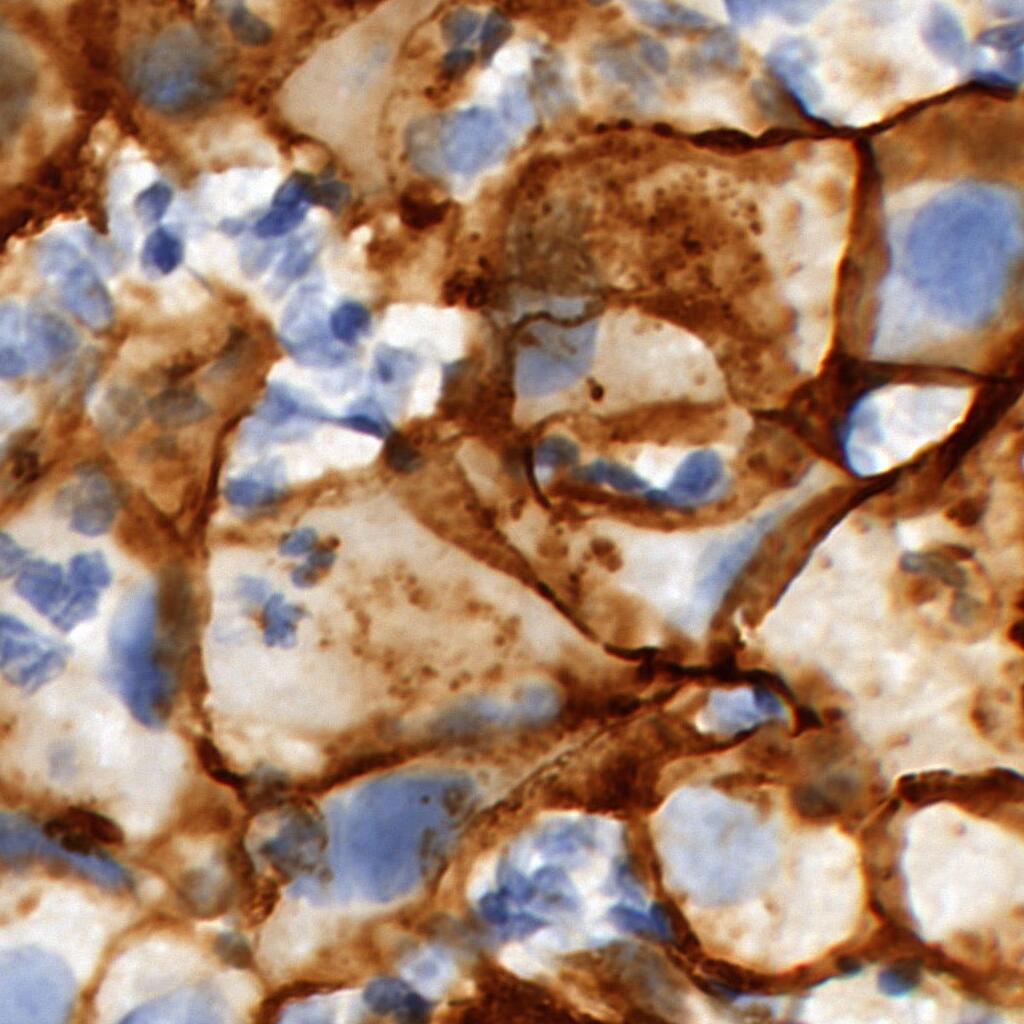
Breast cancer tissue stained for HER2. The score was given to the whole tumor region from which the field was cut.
IHC score of the tumor region: 3+ (positive).